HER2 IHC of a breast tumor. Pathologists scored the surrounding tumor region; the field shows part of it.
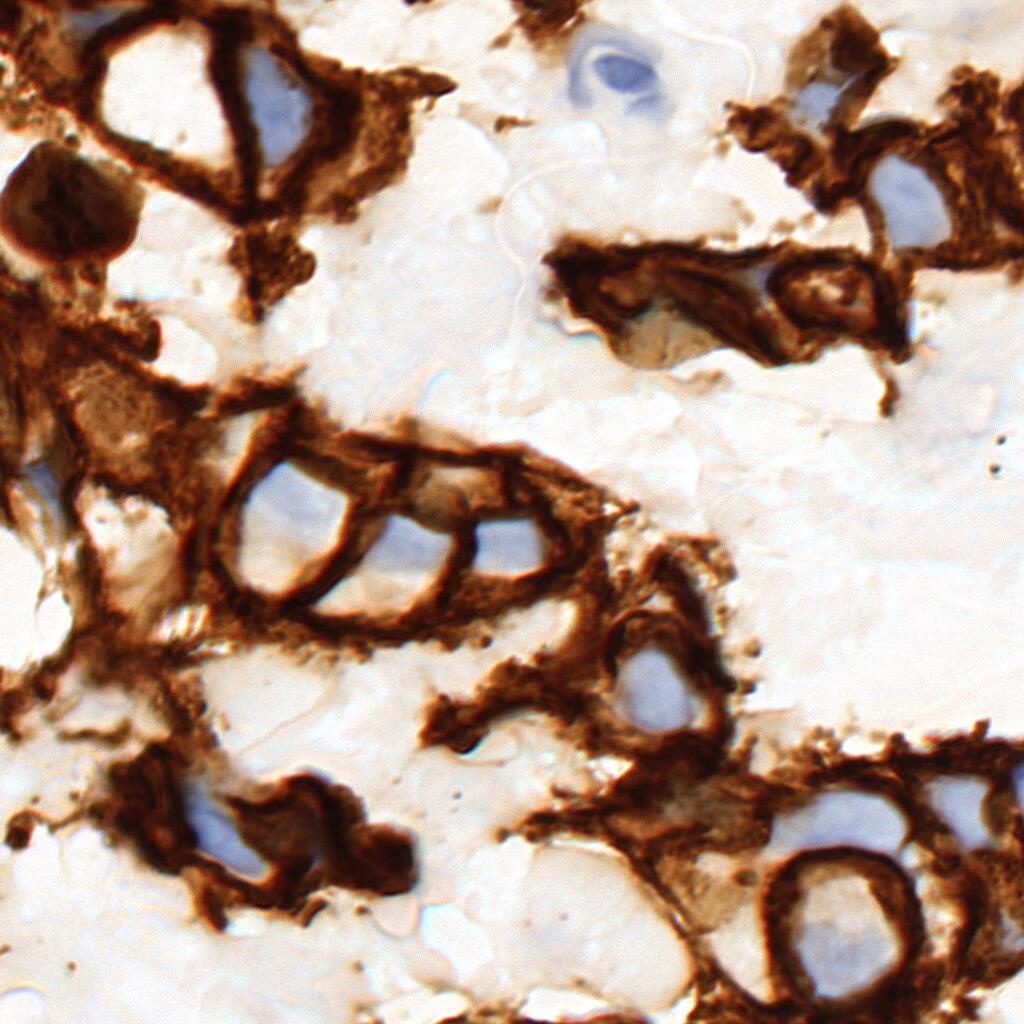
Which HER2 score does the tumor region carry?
The region scores 3+, which is positive.